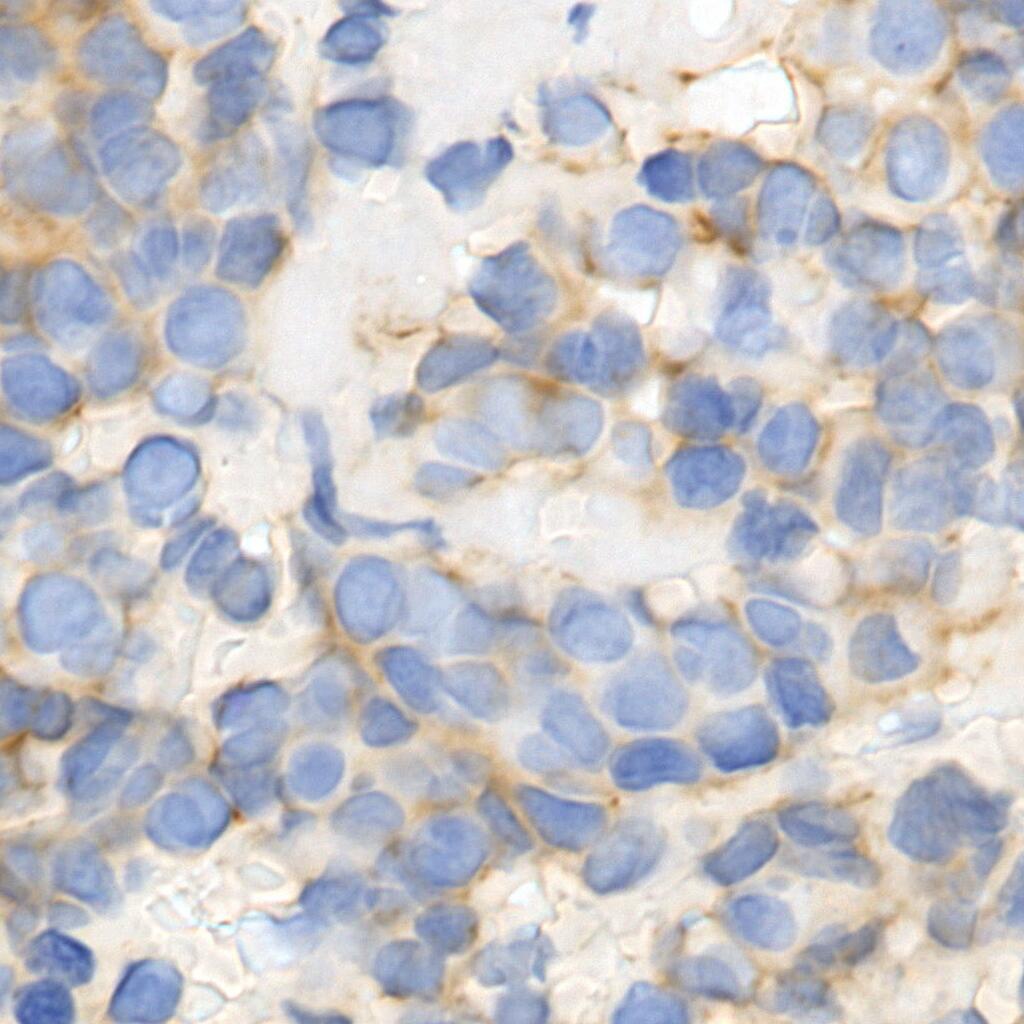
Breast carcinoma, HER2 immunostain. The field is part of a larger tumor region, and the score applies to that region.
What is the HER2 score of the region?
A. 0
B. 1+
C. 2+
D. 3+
B. 1+